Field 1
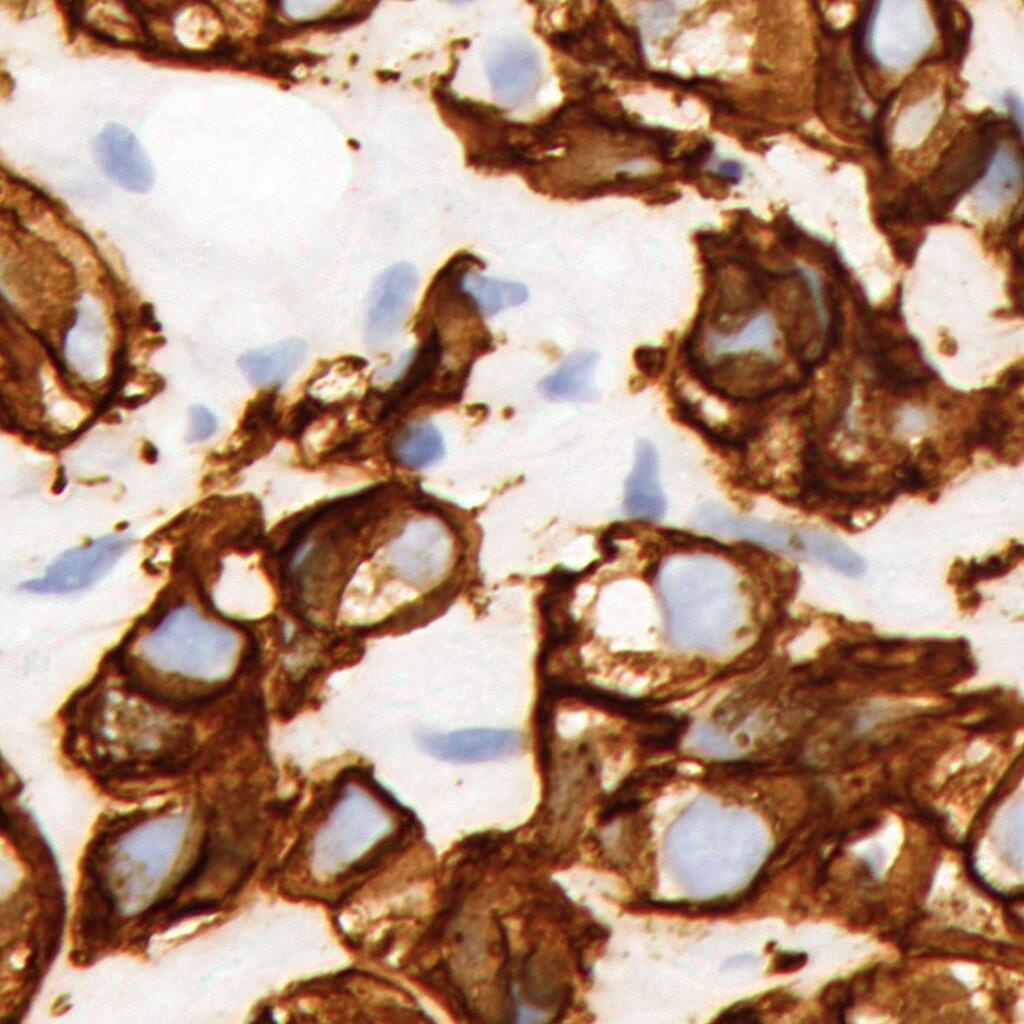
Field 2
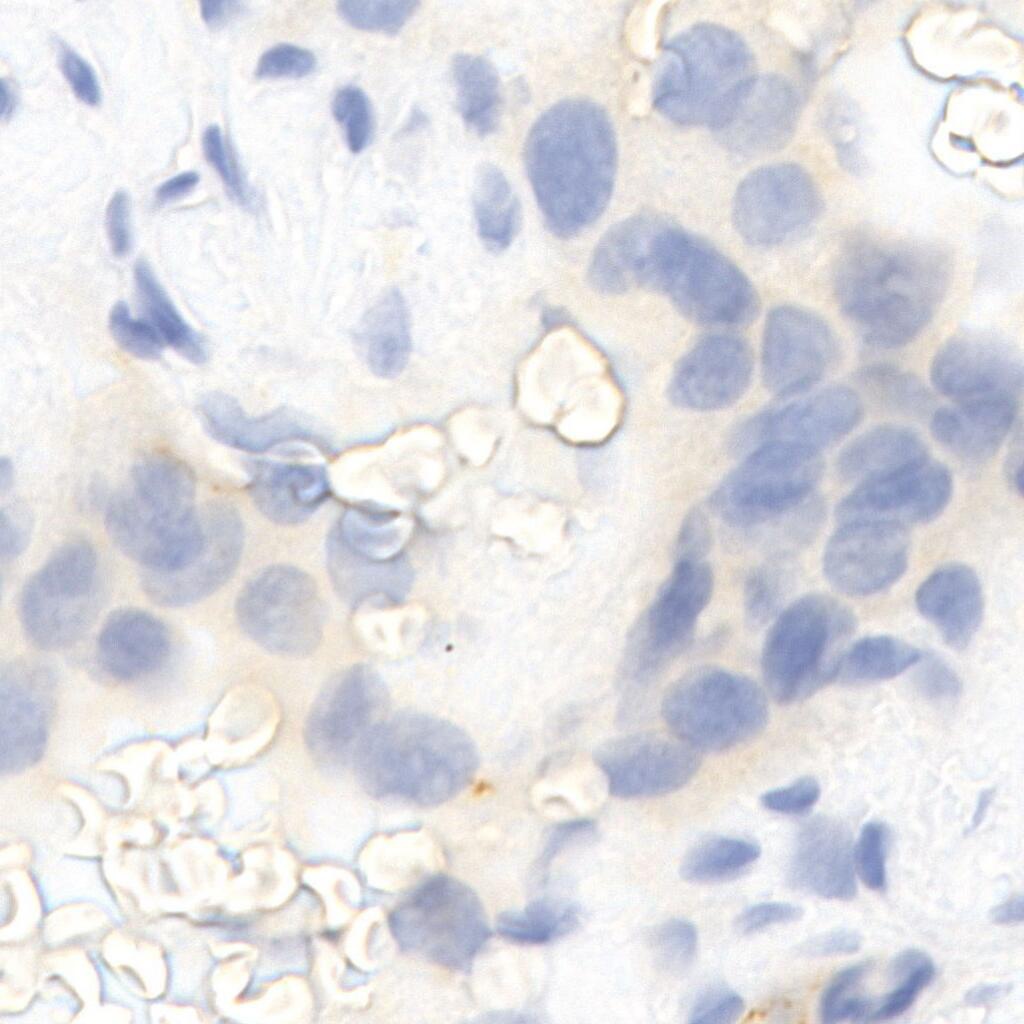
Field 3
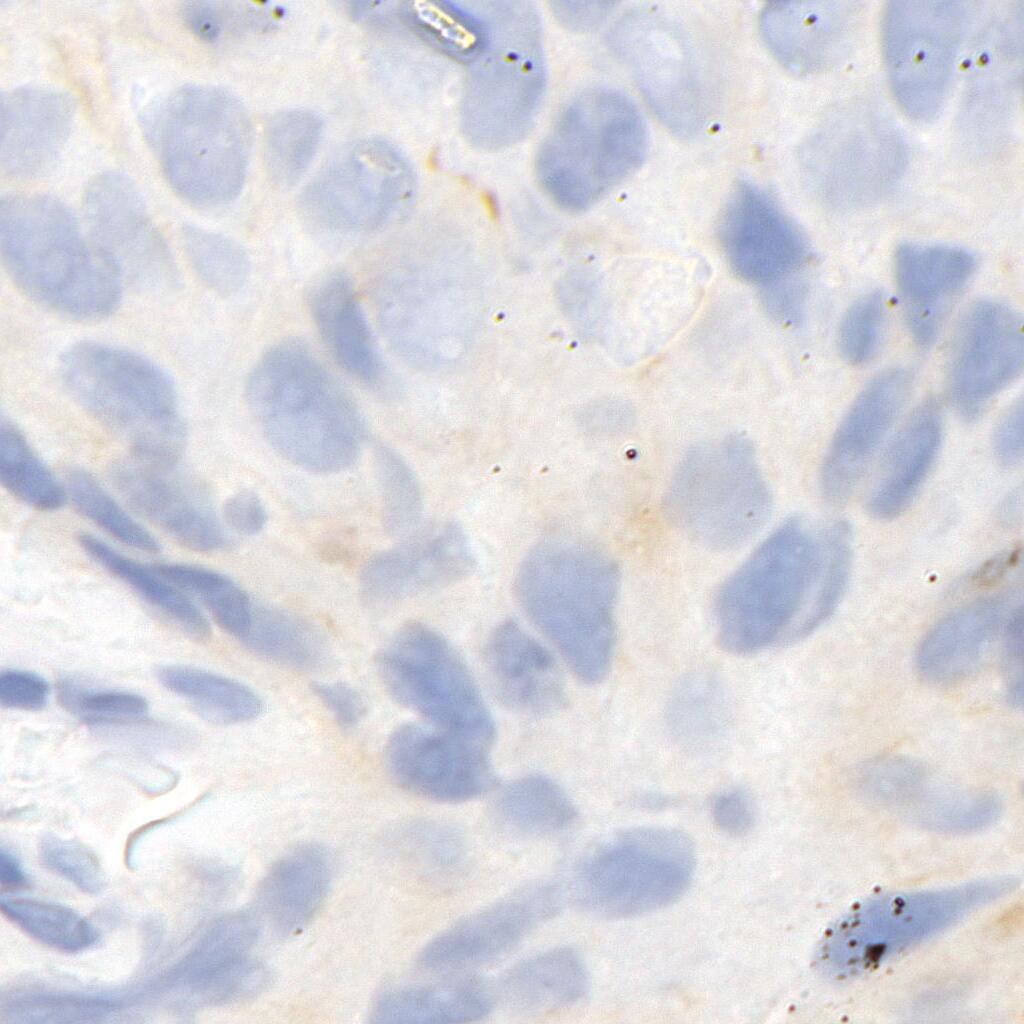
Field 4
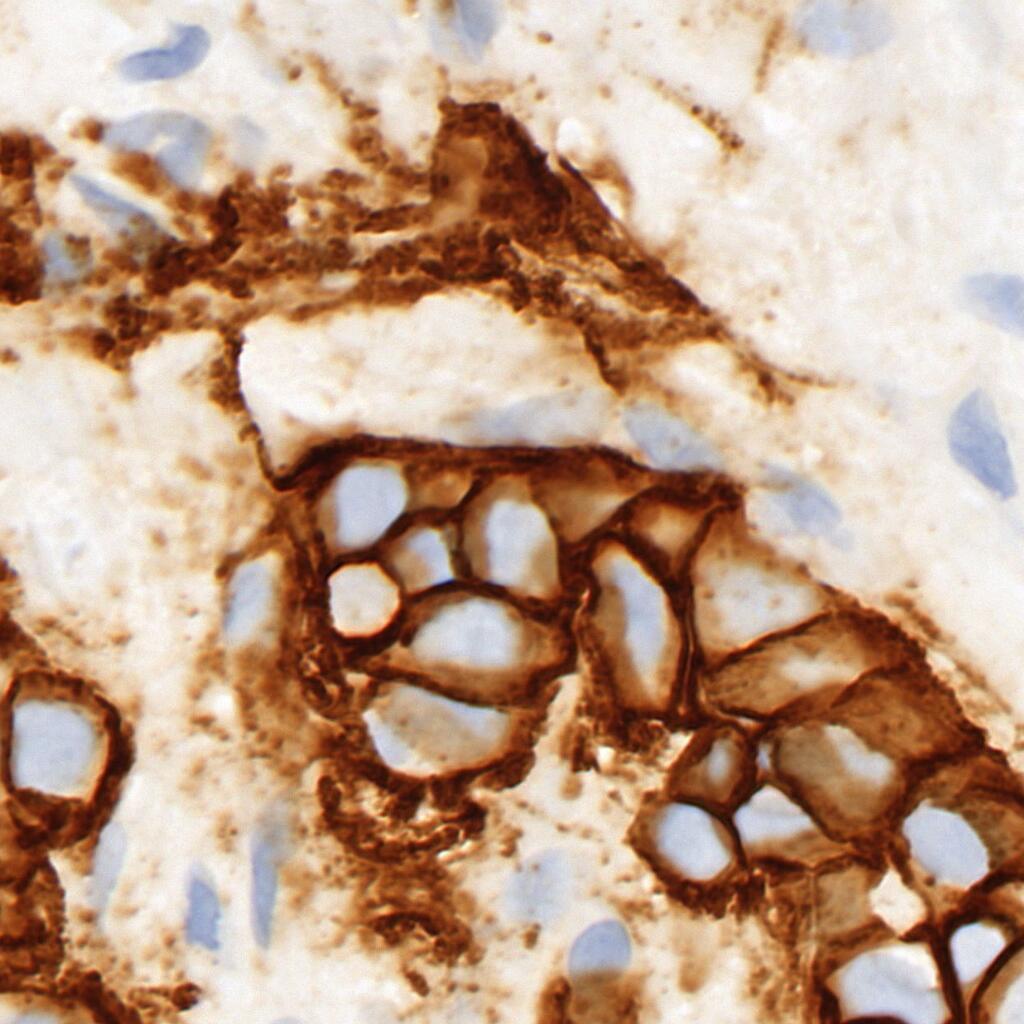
Immunostain for HER2 (ERBB2) on breast carcinoma, high-power view.
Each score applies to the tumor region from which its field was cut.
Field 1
HER2 score of the region: 3+, positive. A patient's HER2 score is read over the whole tumor, not one field.
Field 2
The region is negative for HER2 by immunohistochemistry (score 0).
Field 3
The region is negative for HER2 by immunohistochemistry (score 0).
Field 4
The region is positive for HER2 by immunohistochemistry (score 3+).